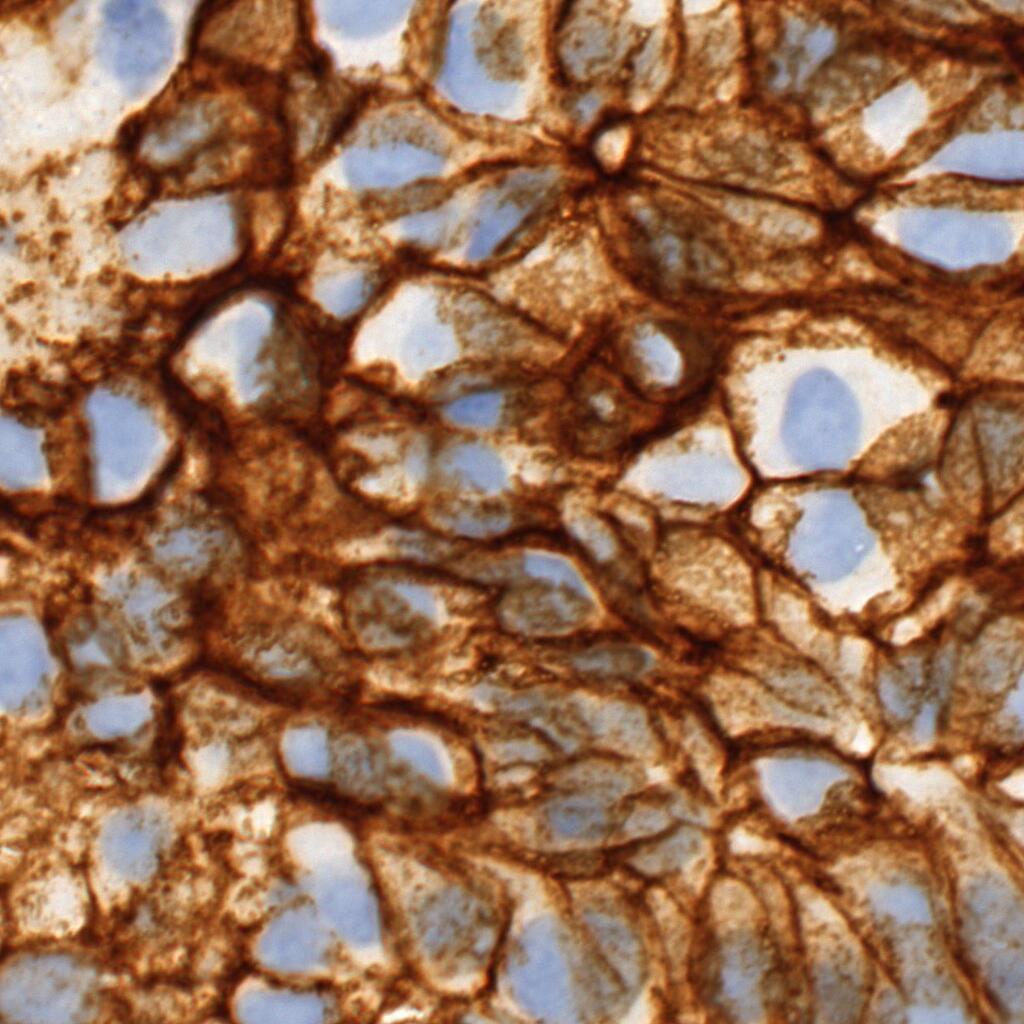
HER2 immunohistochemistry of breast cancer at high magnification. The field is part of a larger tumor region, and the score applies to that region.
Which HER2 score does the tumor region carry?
The region scores 3+, a score defined as strong, complete circumferential membrane staining in more than 10% of tumor cells. The result is positive. A patient's HER2 score is read over the whole tumor, not one field.